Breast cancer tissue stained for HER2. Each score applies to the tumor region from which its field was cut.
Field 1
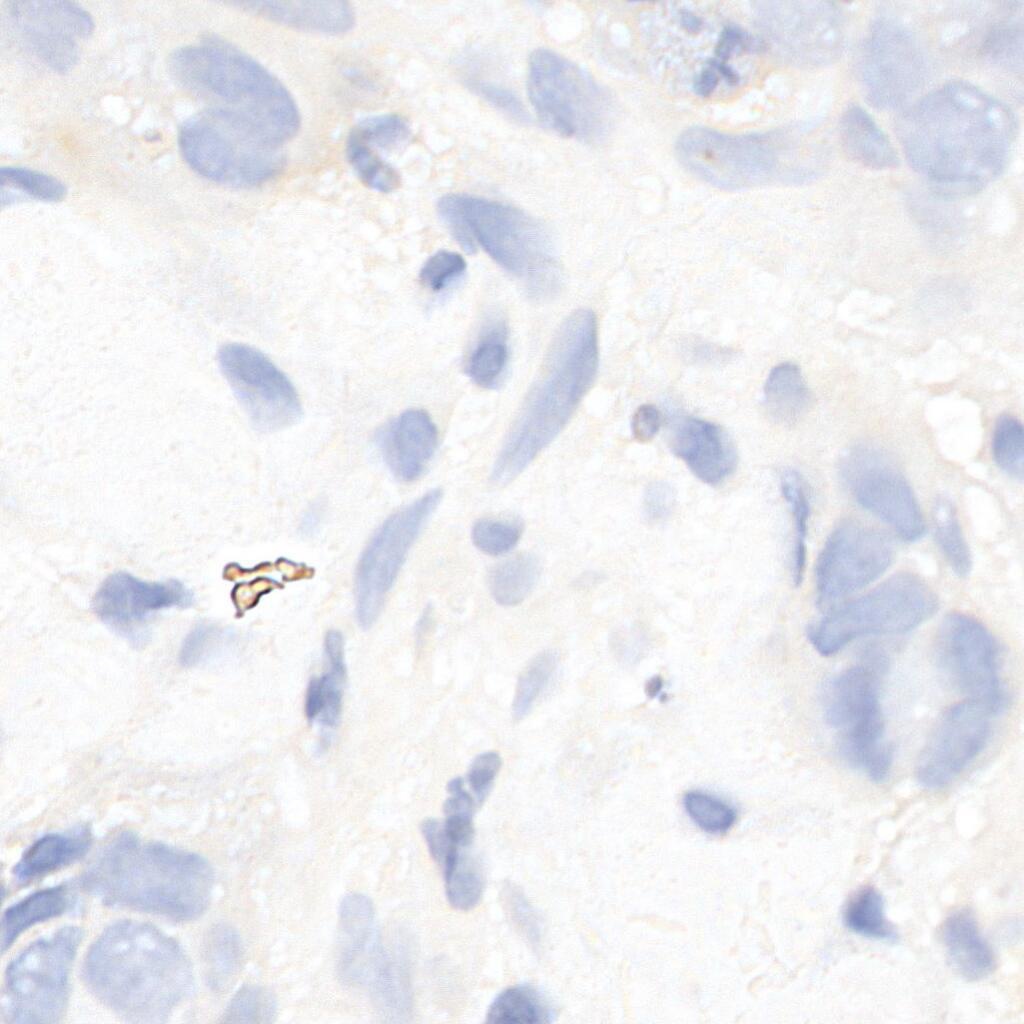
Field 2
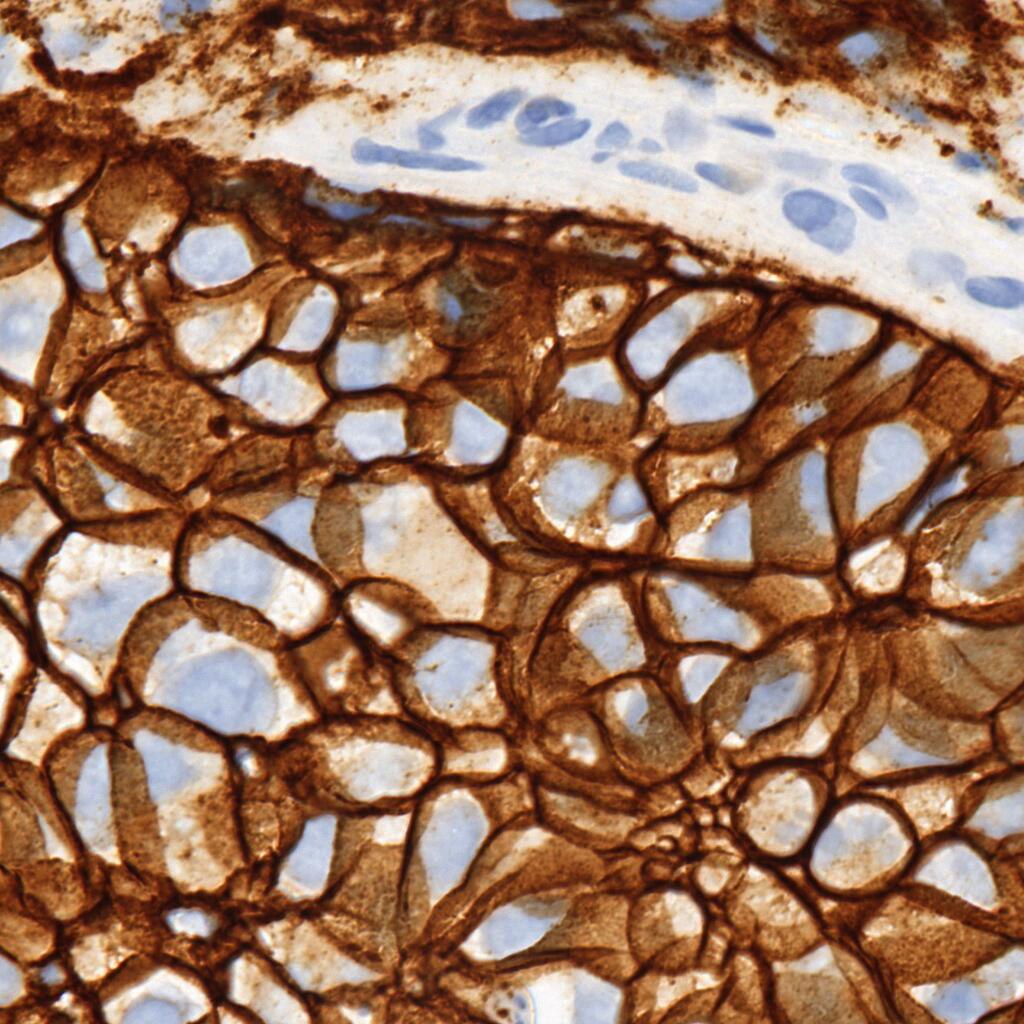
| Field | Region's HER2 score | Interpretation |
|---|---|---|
| 1 | 0 | negative |
| 2 | 3+ | positive |